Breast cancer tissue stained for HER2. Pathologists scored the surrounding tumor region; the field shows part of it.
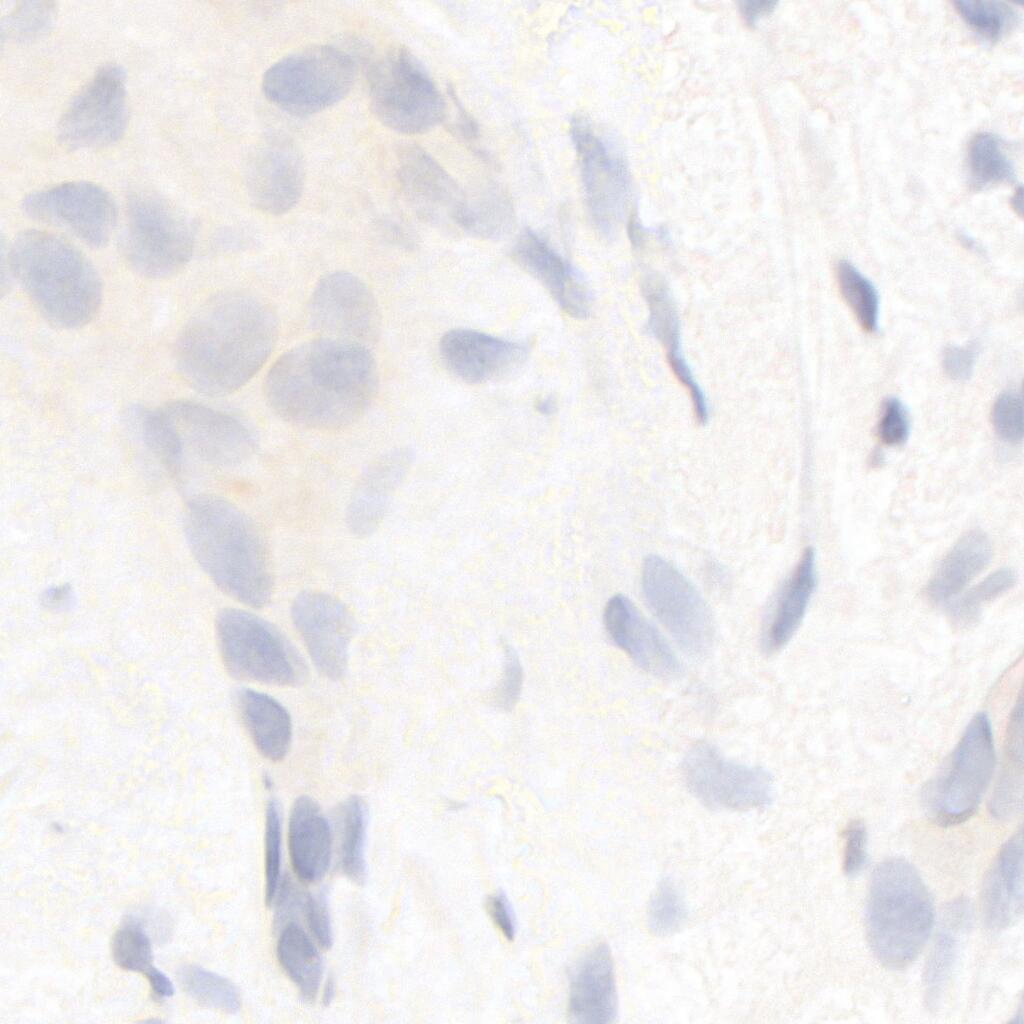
HER2 score of the region: 0
Interpretation: negative